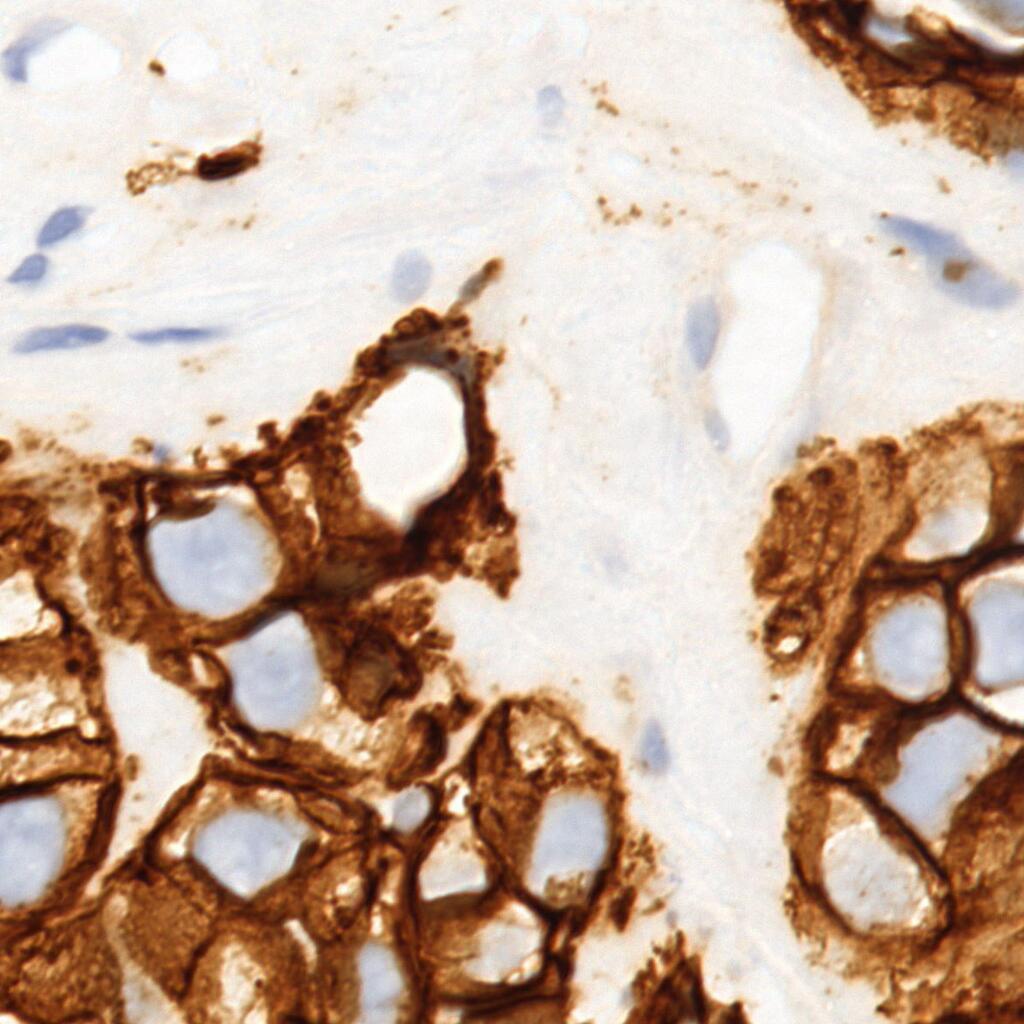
Breast carcinoma, HER2 immunostain.
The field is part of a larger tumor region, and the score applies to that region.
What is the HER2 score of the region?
HER2 score of the region: 3+ (positive).